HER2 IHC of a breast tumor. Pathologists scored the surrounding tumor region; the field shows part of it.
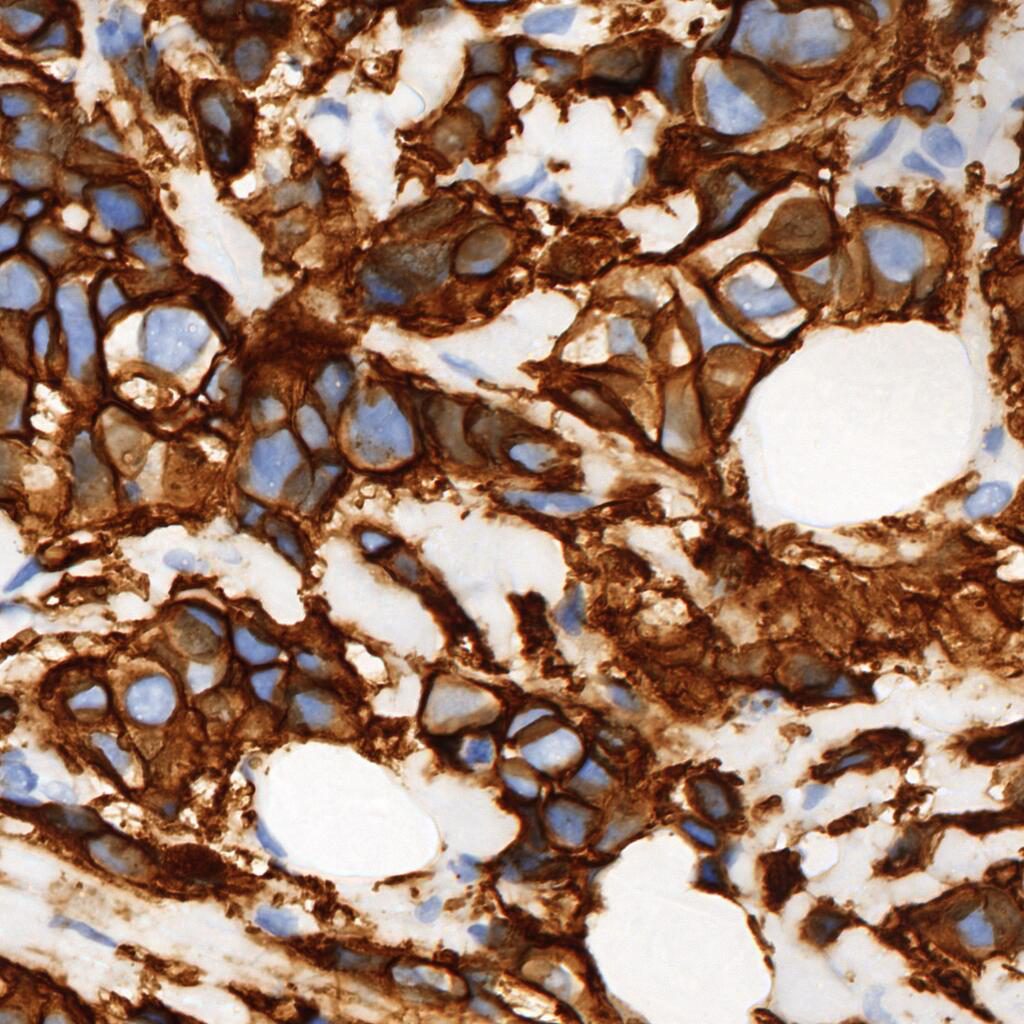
IHC score of the tumor region: 3+
Interpretation: positive